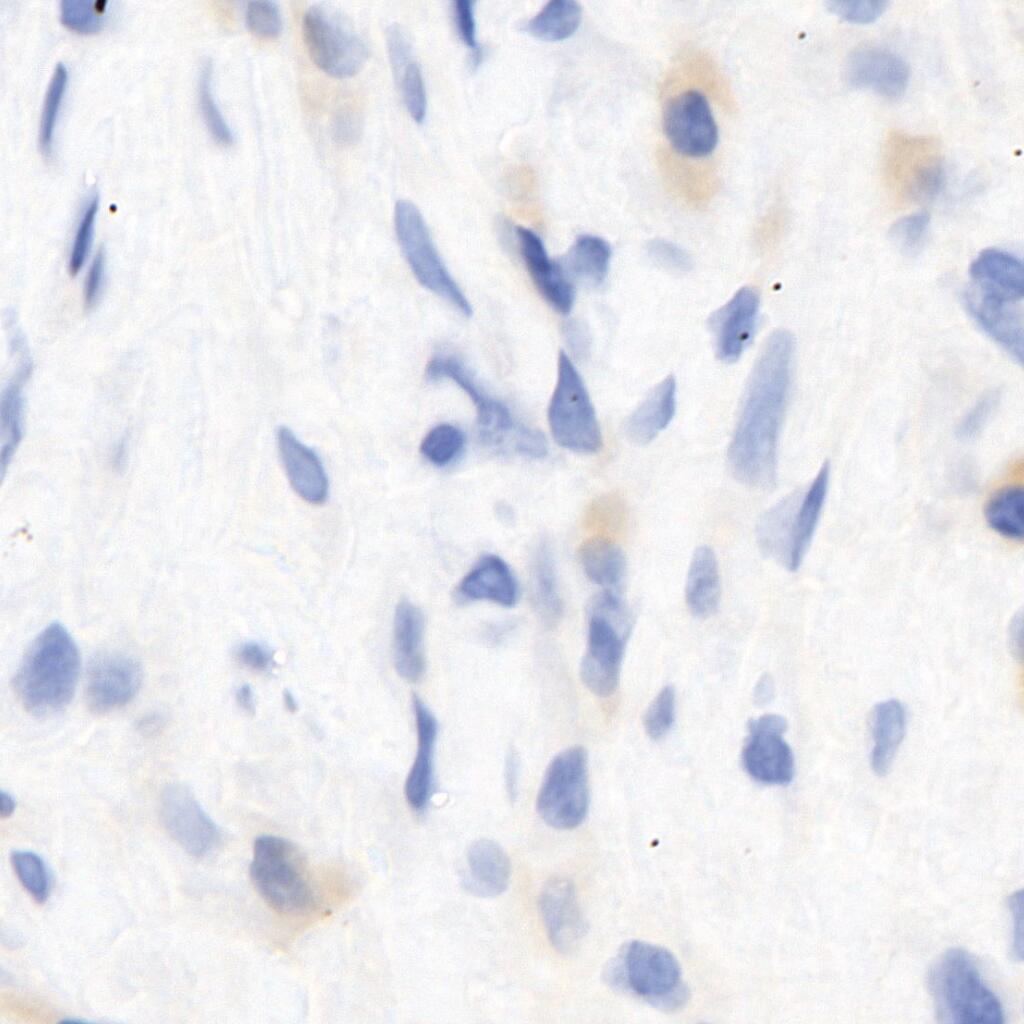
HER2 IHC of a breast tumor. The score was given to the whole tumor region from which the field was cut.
The region is negative for HER2 by immunohistochemistry (score 0).